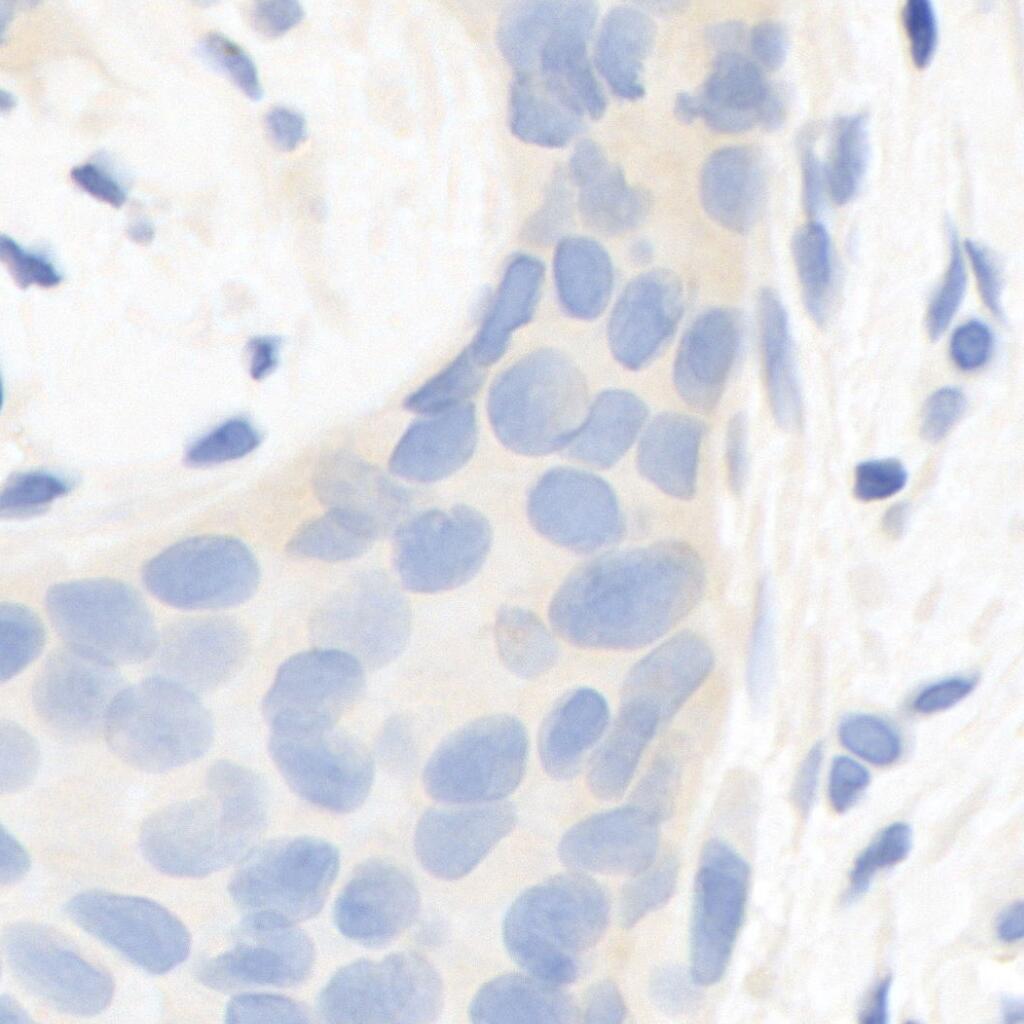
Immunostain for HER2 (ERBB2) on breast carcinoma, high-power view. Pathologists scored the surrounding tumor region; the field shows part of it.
Region's HER2 IHC score: 0
Interpretation: negative